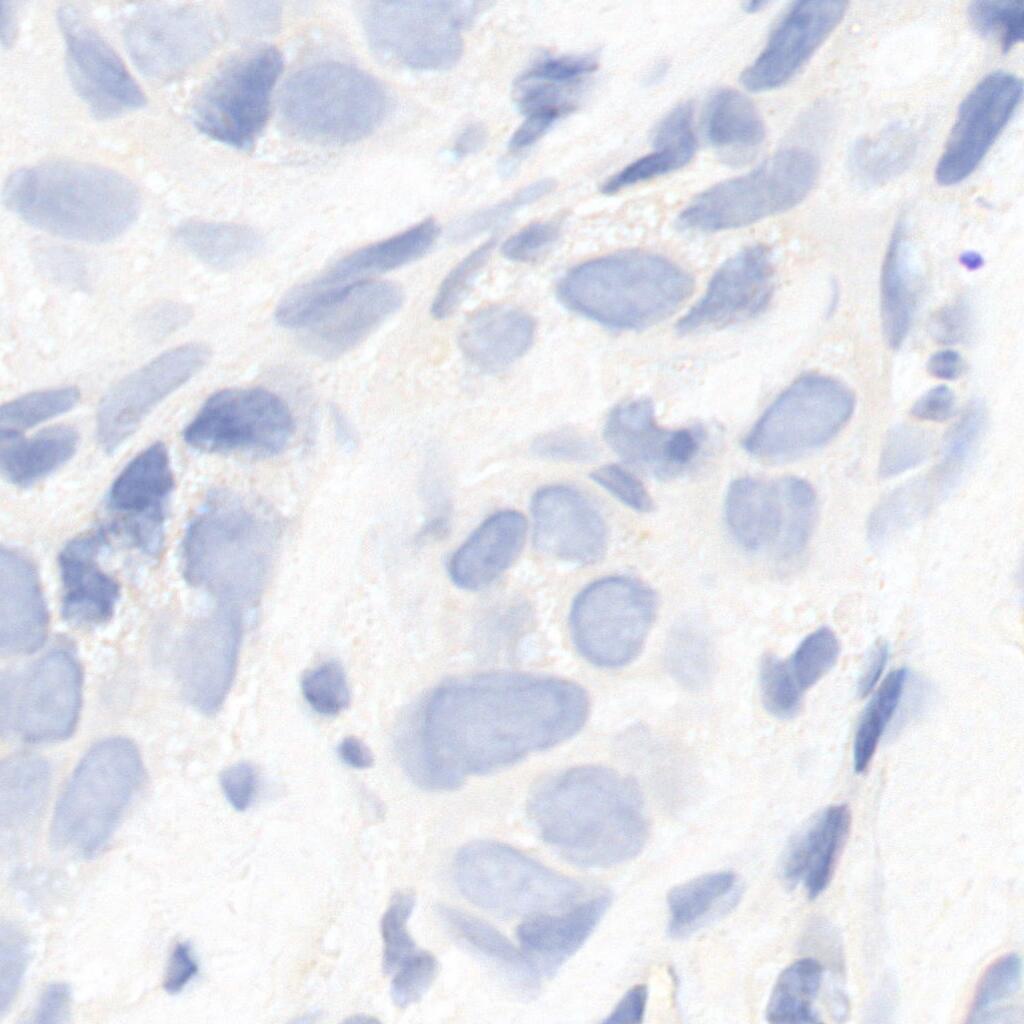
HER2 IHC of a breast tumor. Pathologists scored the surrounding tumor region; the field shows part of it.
Region's HER2 IHC score: 0
Interpretation: negative